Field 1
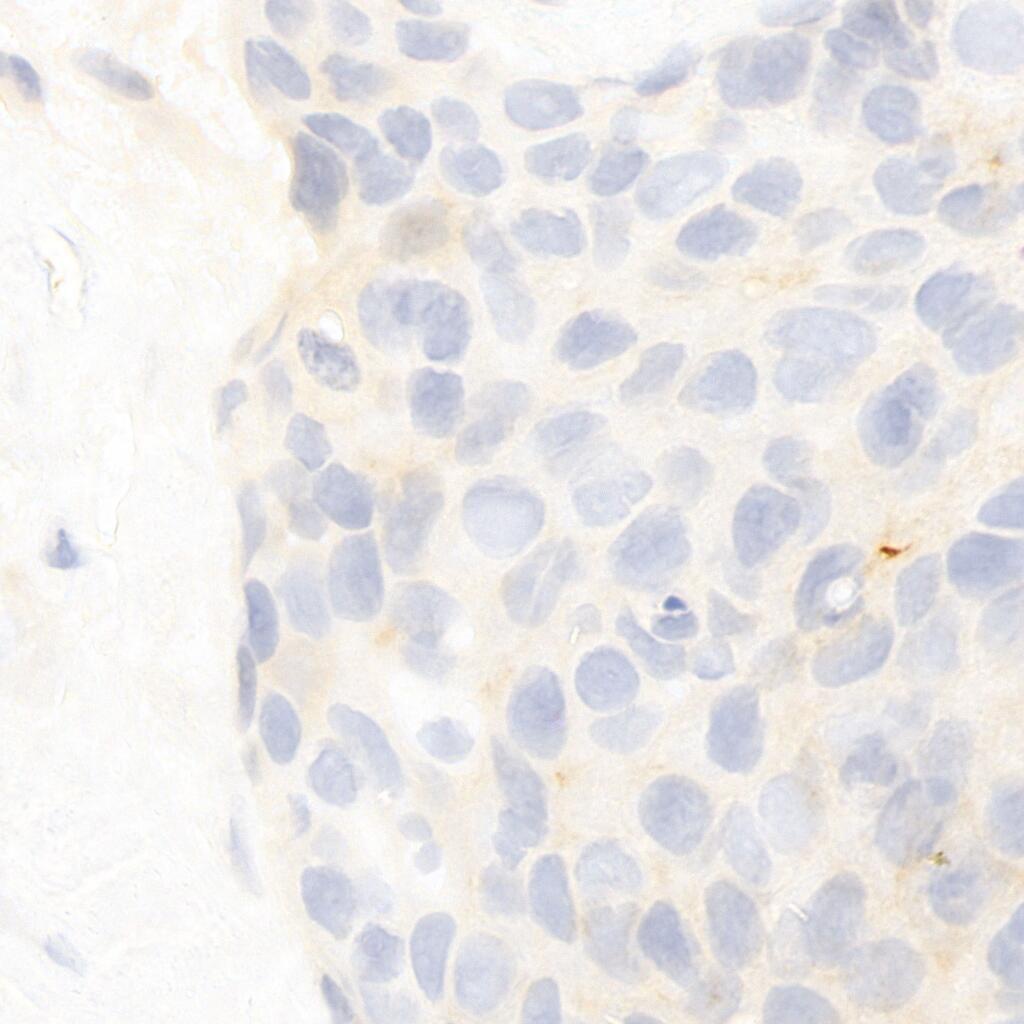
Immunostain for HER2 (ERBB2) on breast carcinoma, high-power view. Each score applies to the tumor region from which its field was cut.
Region's HER2 IHC score: 0, negative.
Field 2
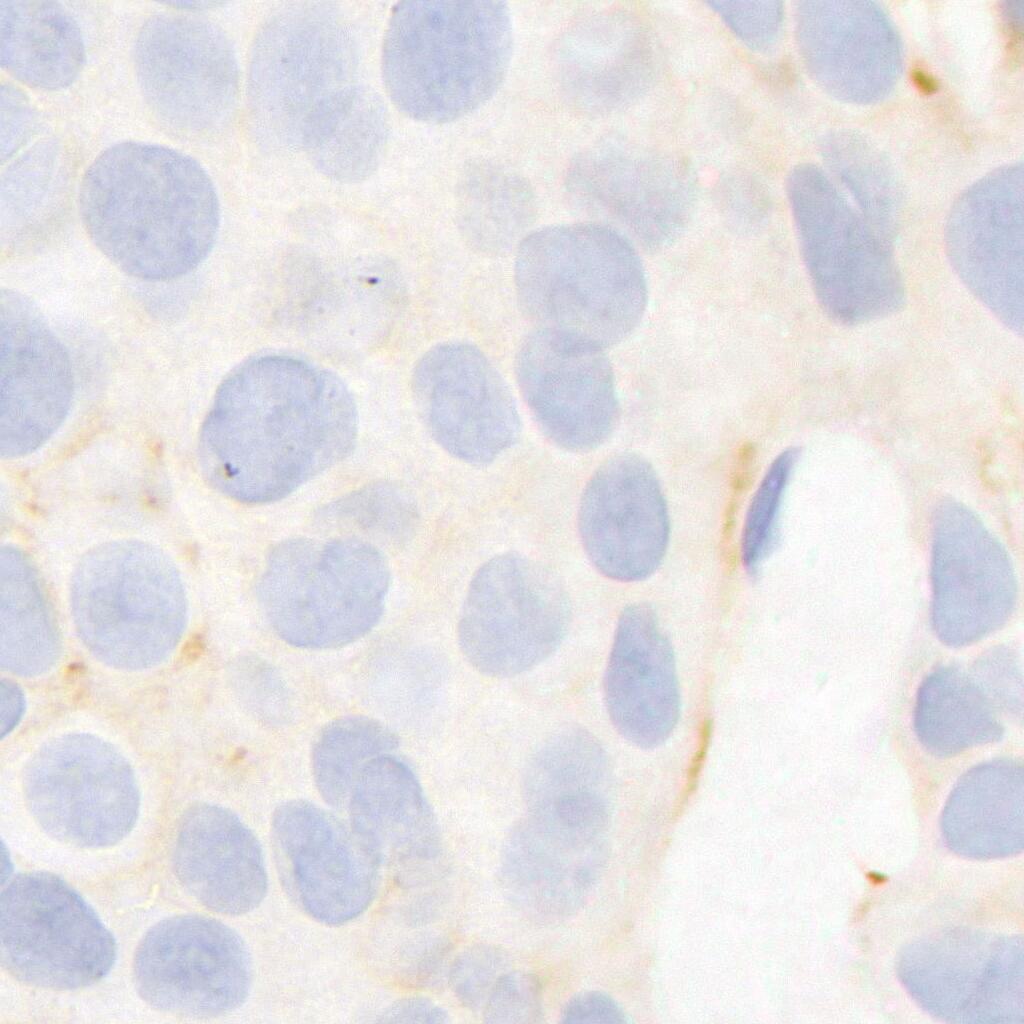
The region scores 1+, which is negative.
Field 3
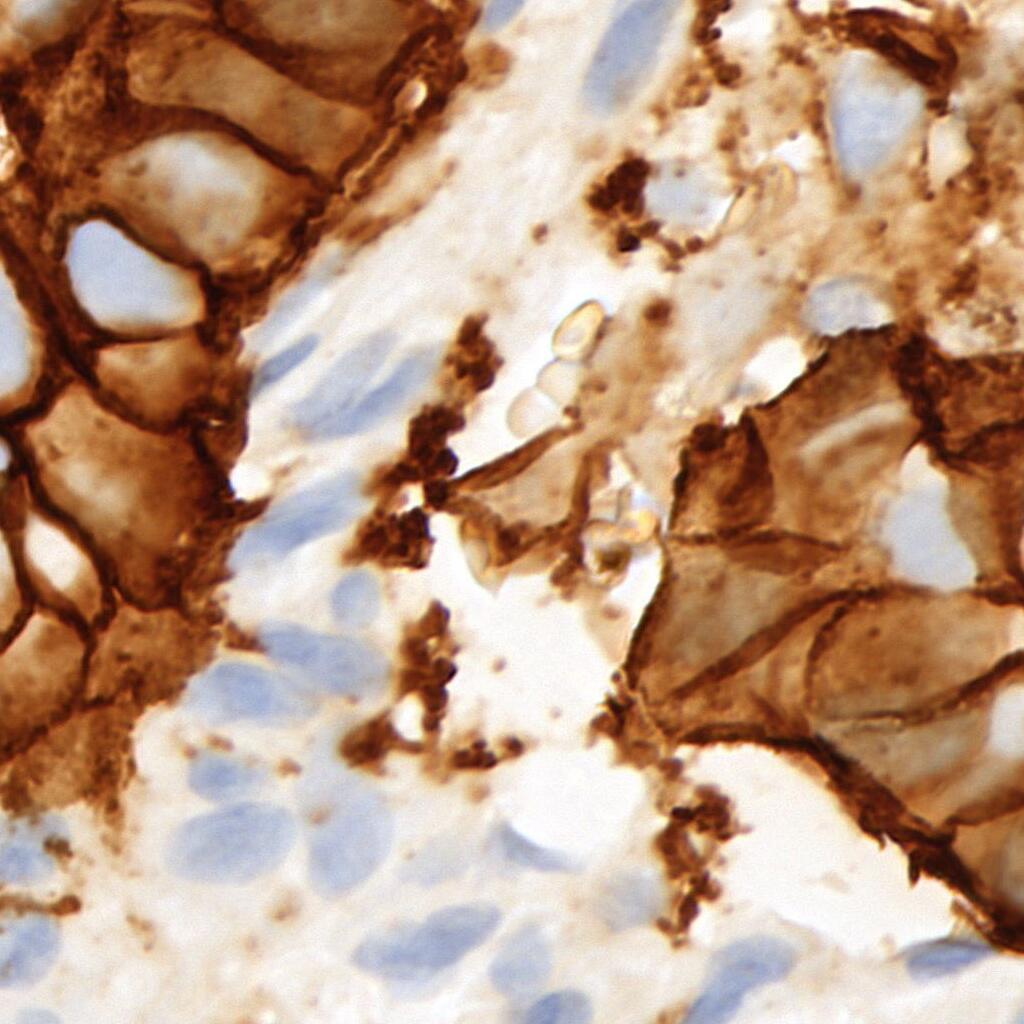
The region scores 3+, which is positive.
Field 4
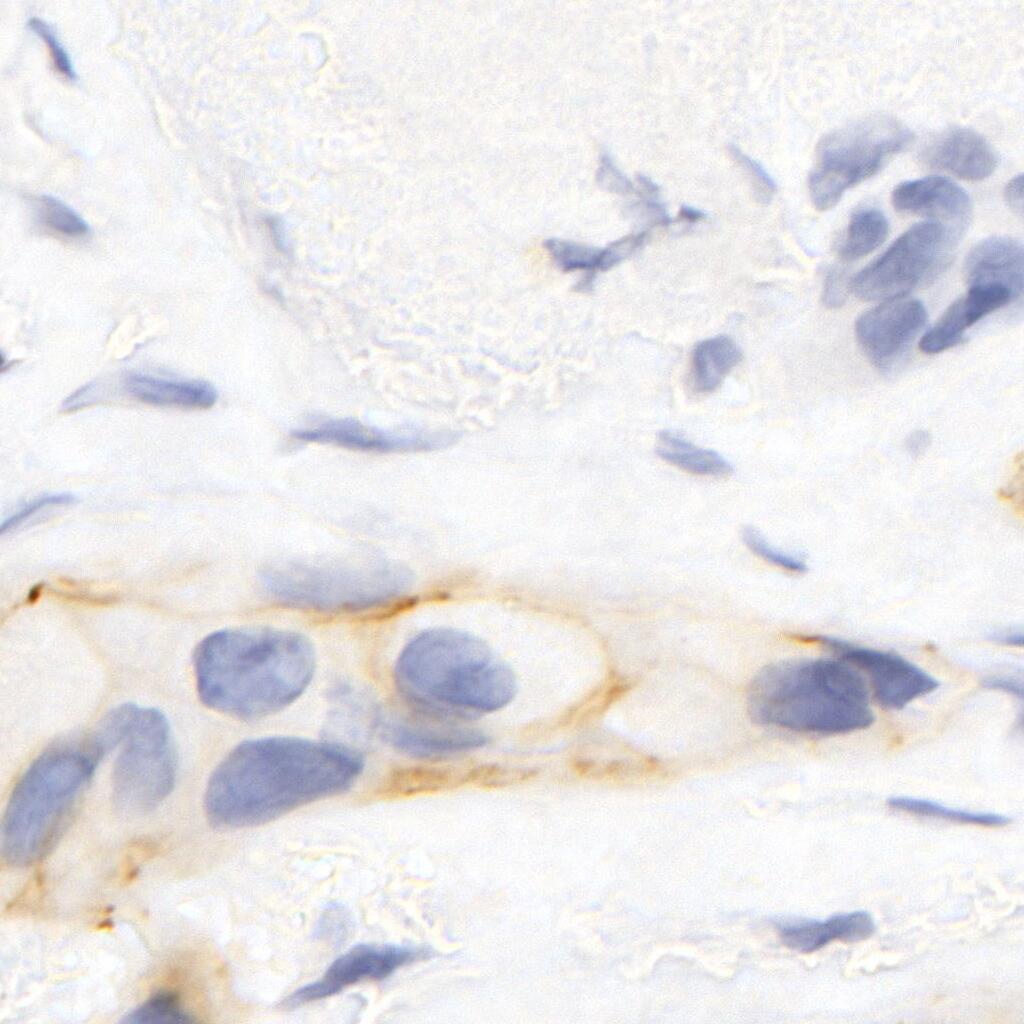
IHC score of the tumor region: 1+, negative.